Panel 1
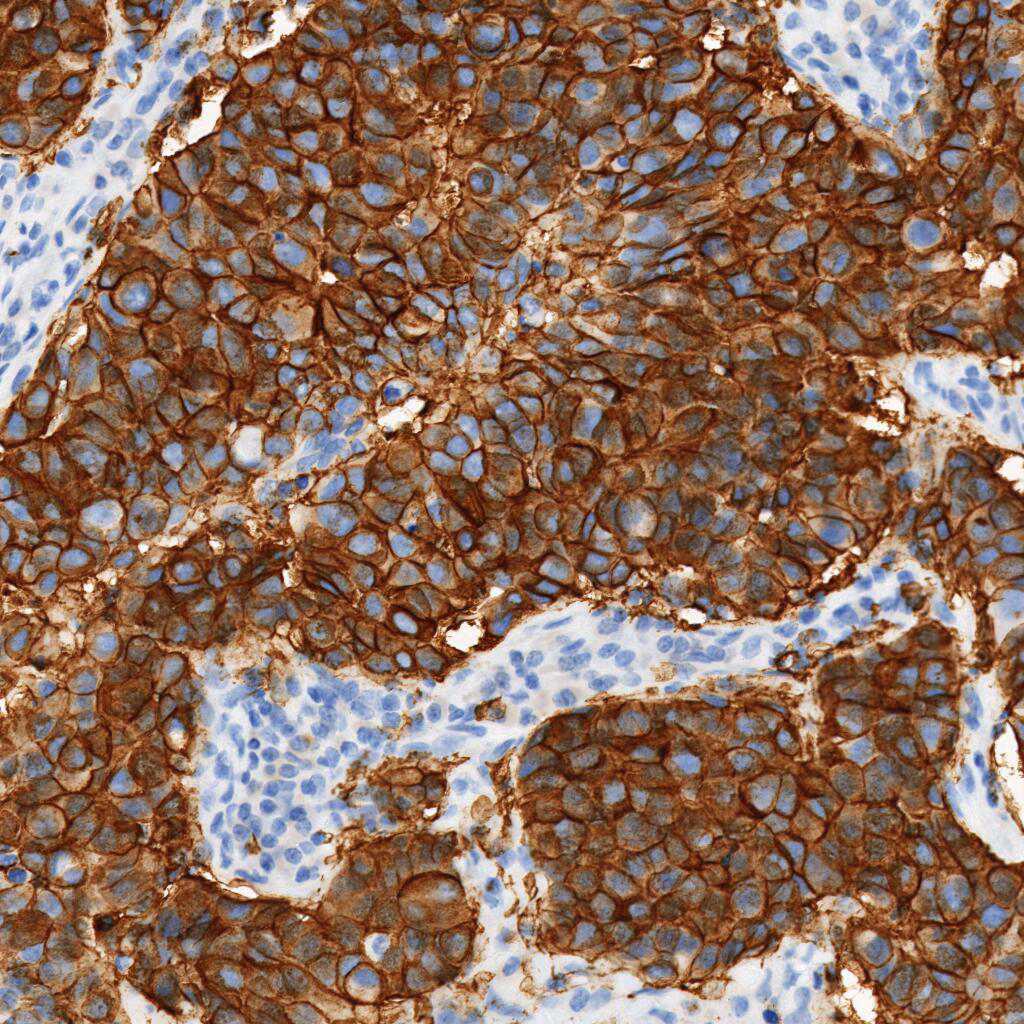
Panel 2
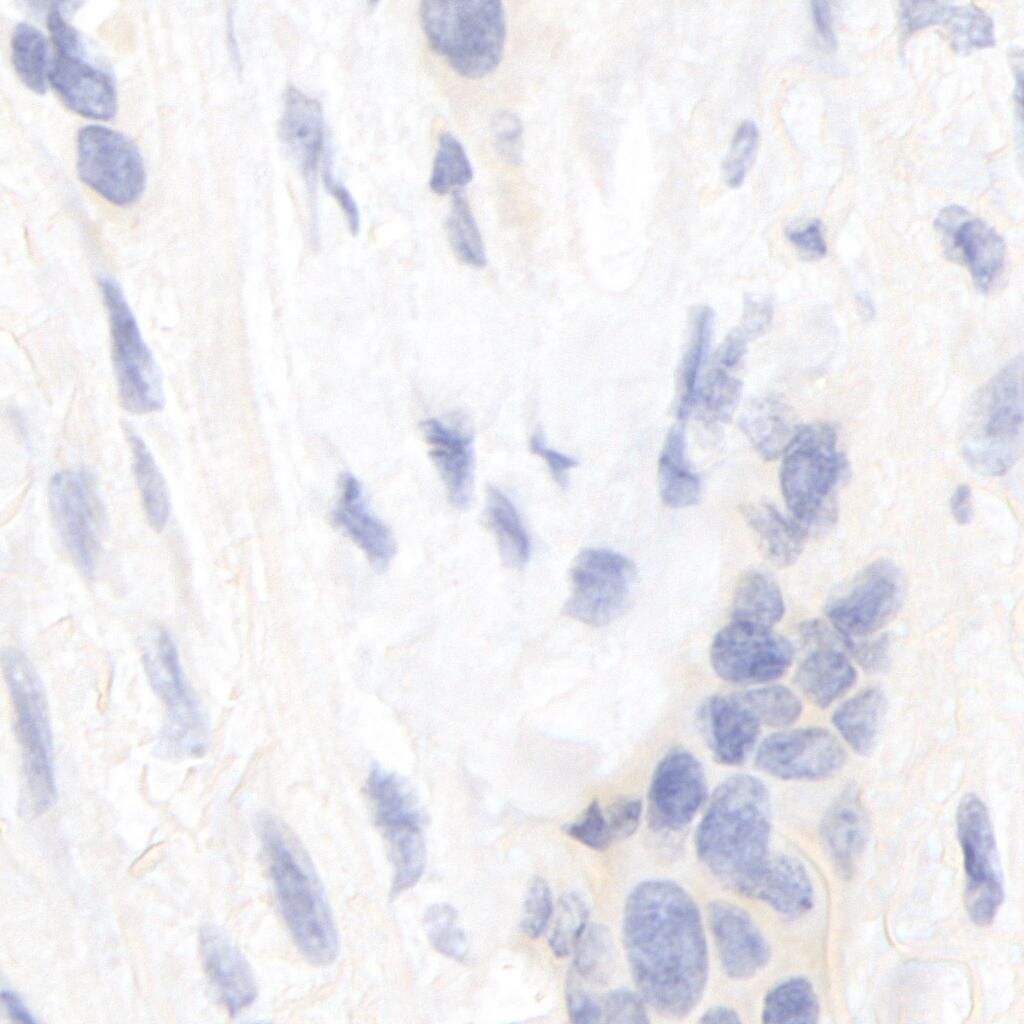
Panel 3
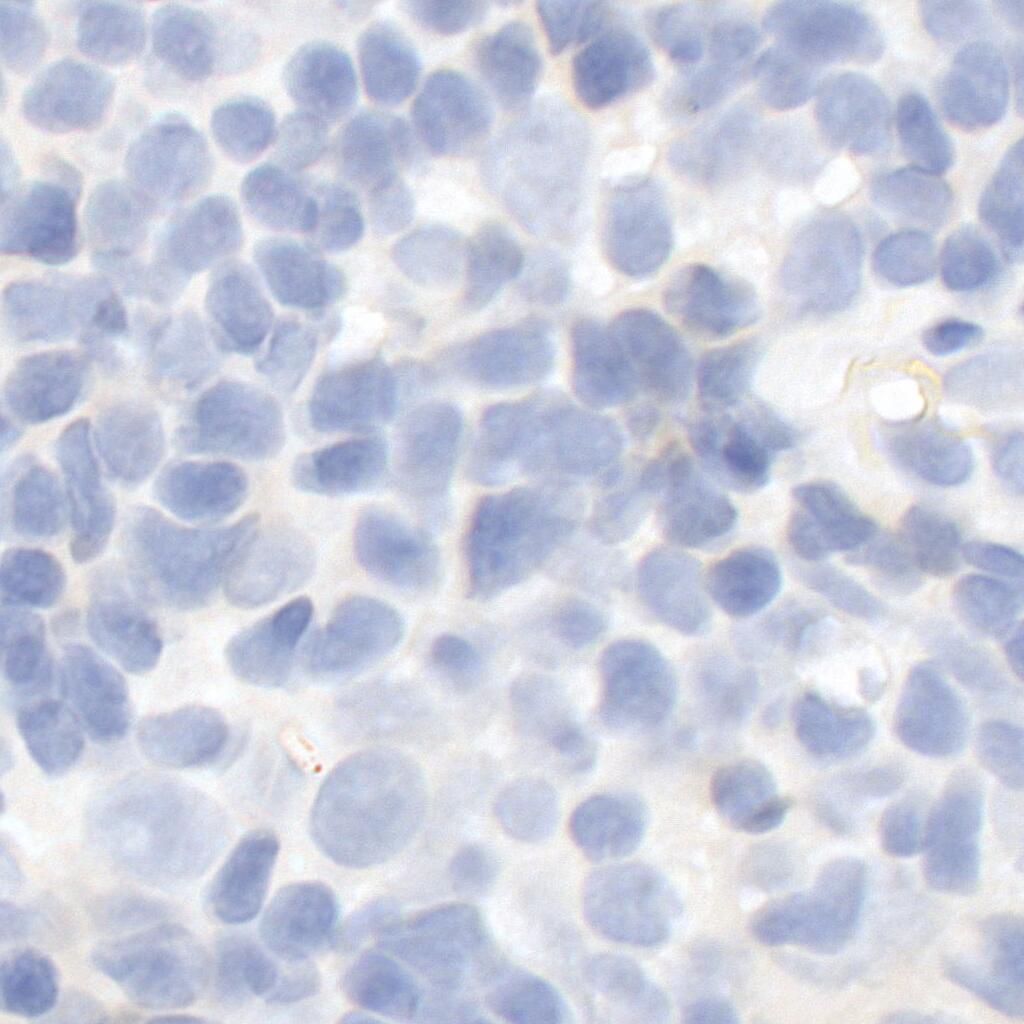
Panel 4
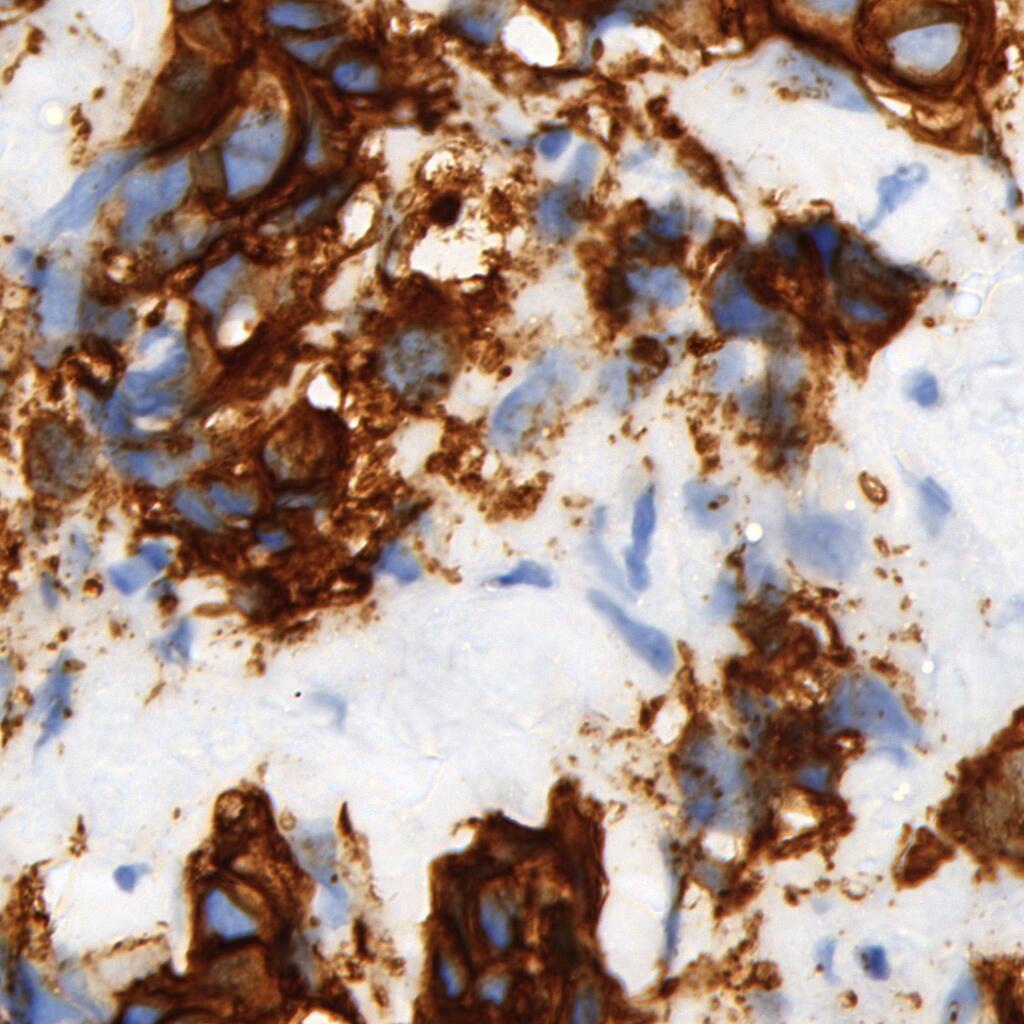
Immunostain for HER2 (ERBB2) on breast carcinoma, high-power view.
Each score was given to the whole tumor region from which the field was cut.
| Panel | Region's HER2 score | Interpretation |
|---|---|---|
| 1 | 3+ | positive |
| 2 | 0 | negative |
| 3 | 0 | negative |
| 4 | 3+ | positive |